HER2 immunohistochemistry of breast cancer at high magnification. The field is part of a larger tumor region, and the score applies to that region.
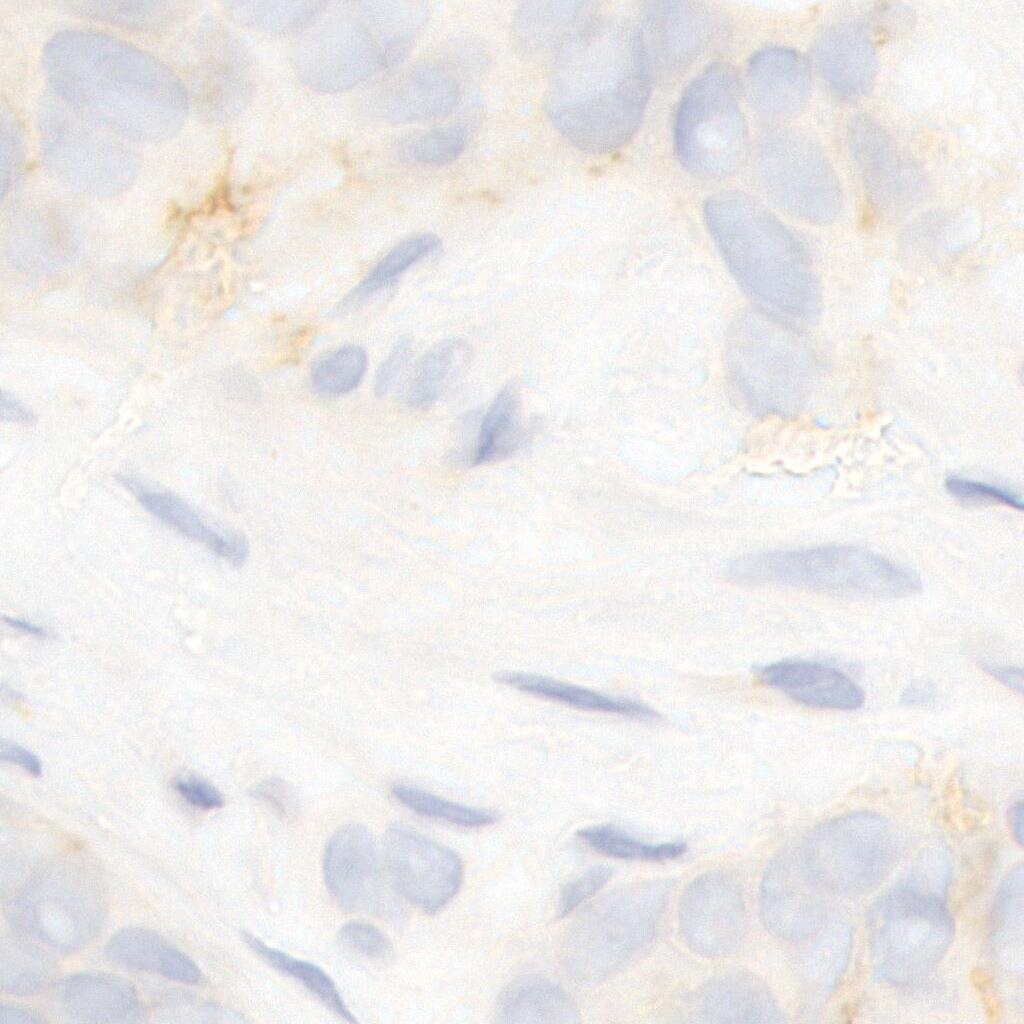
{"region_her2_score": "0", "interpretation": "negative"}